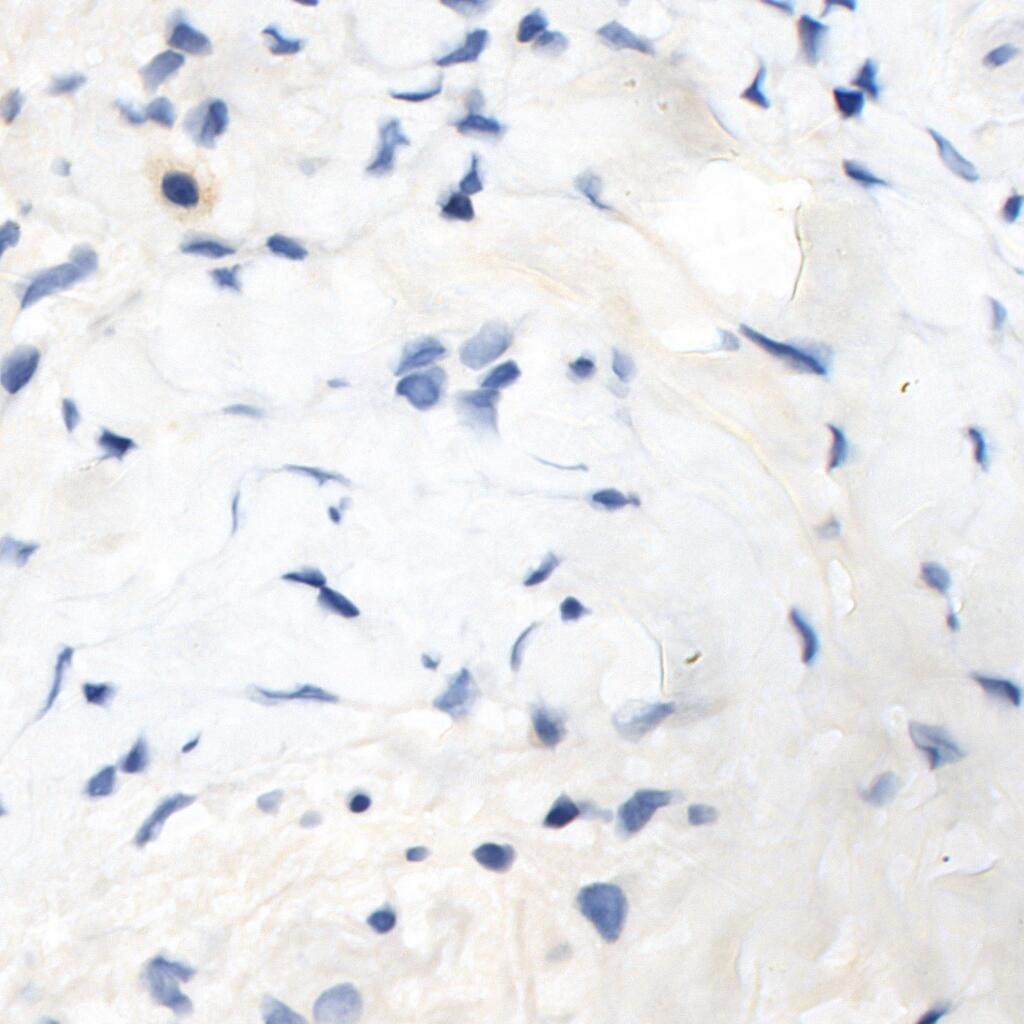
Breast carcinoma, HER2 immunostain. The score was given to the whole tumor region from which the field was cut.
Region's HER2 IHC score: 0 (negative).